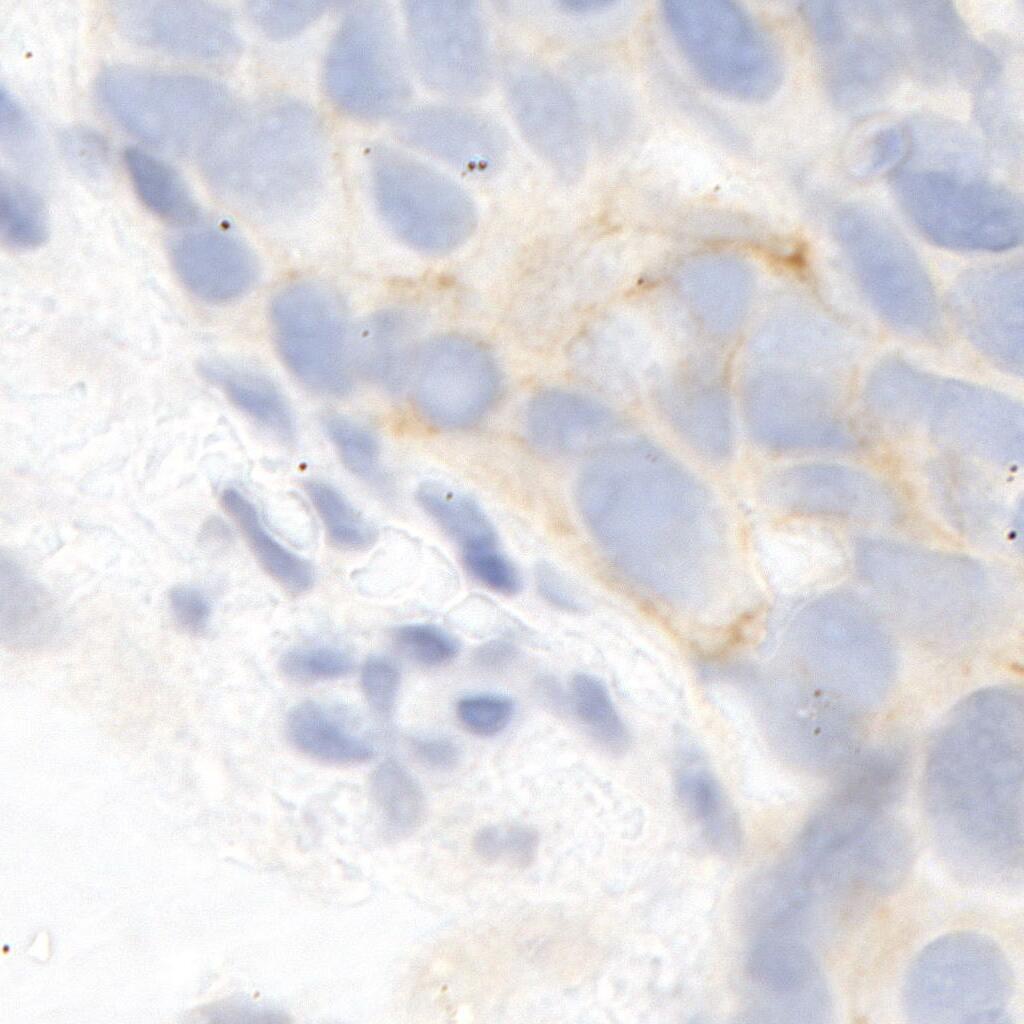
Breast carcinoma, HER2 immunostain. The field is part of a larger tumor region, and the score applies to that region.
IHC score of the tumor region: 0
Interpretation: negative